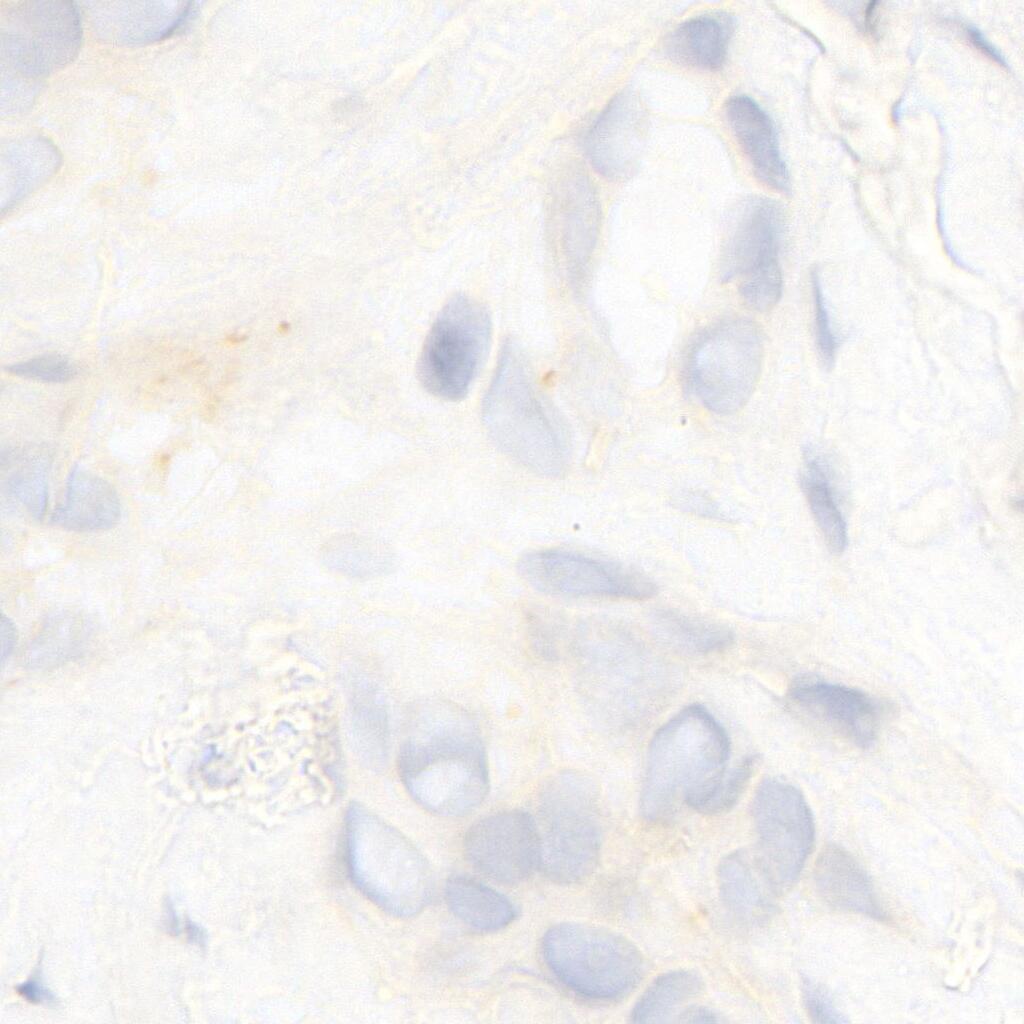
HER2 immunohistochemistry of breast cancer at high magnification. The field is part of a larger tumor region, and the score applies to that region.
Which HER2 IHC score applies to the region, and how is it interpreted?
IHC score of the tumor region: 0, negative.